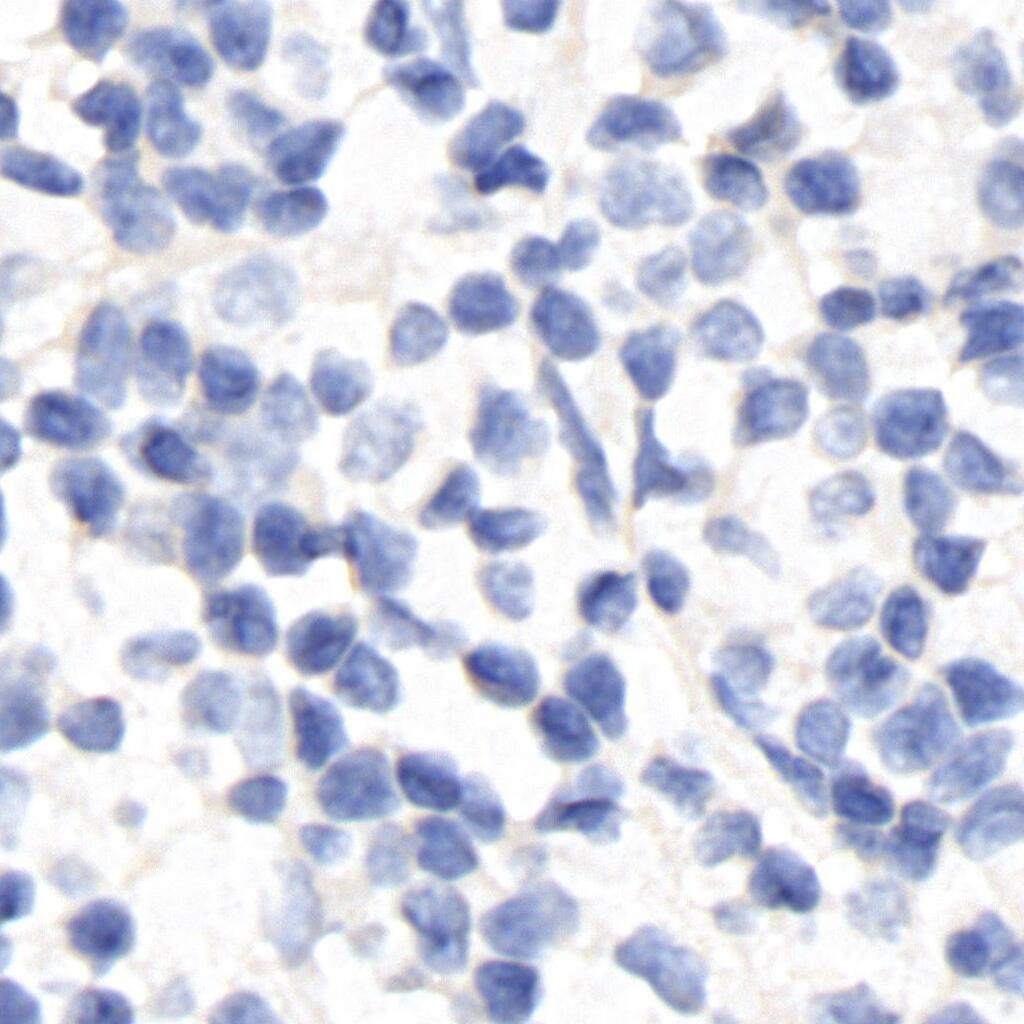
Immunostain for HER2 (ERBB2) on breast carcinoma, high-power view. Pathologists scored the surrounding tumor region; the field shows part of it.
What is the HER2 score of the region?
The region is negative for HER2 by immunohistochemistry (score 0).